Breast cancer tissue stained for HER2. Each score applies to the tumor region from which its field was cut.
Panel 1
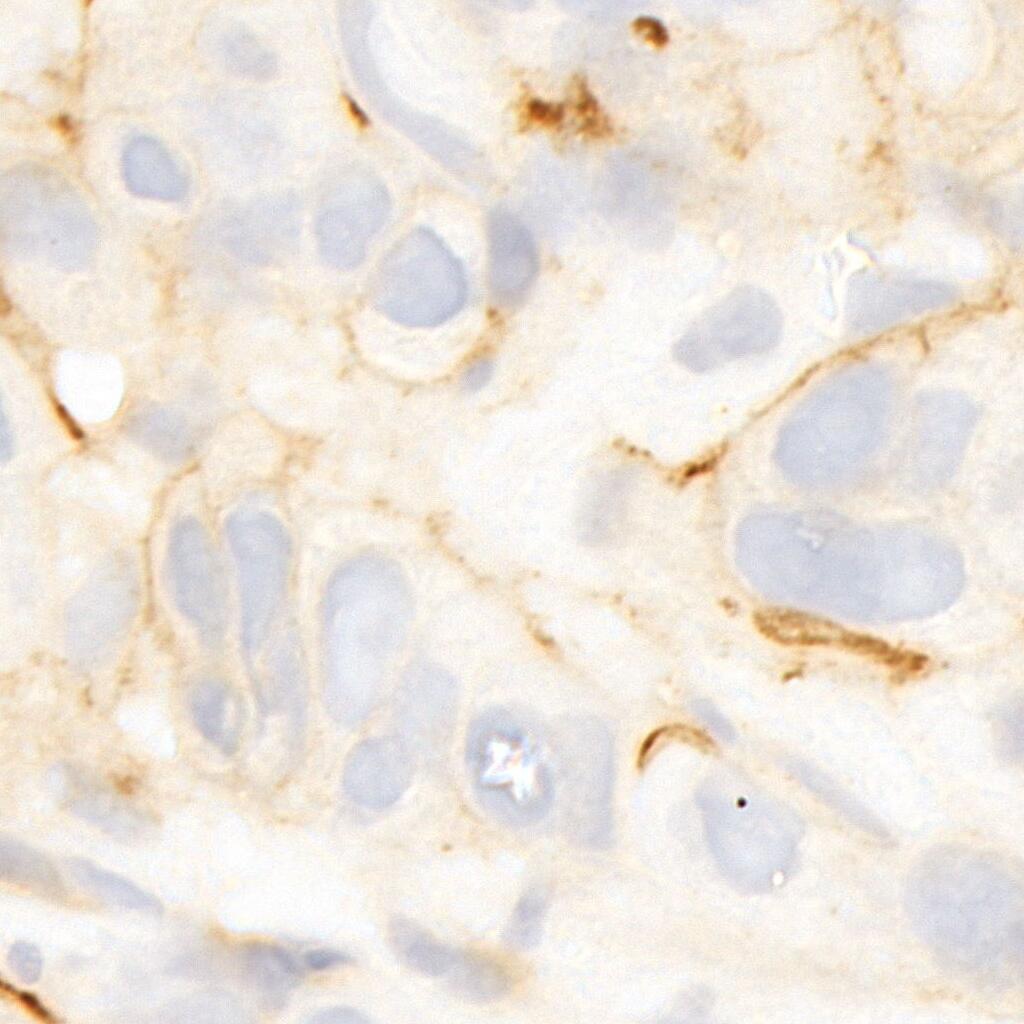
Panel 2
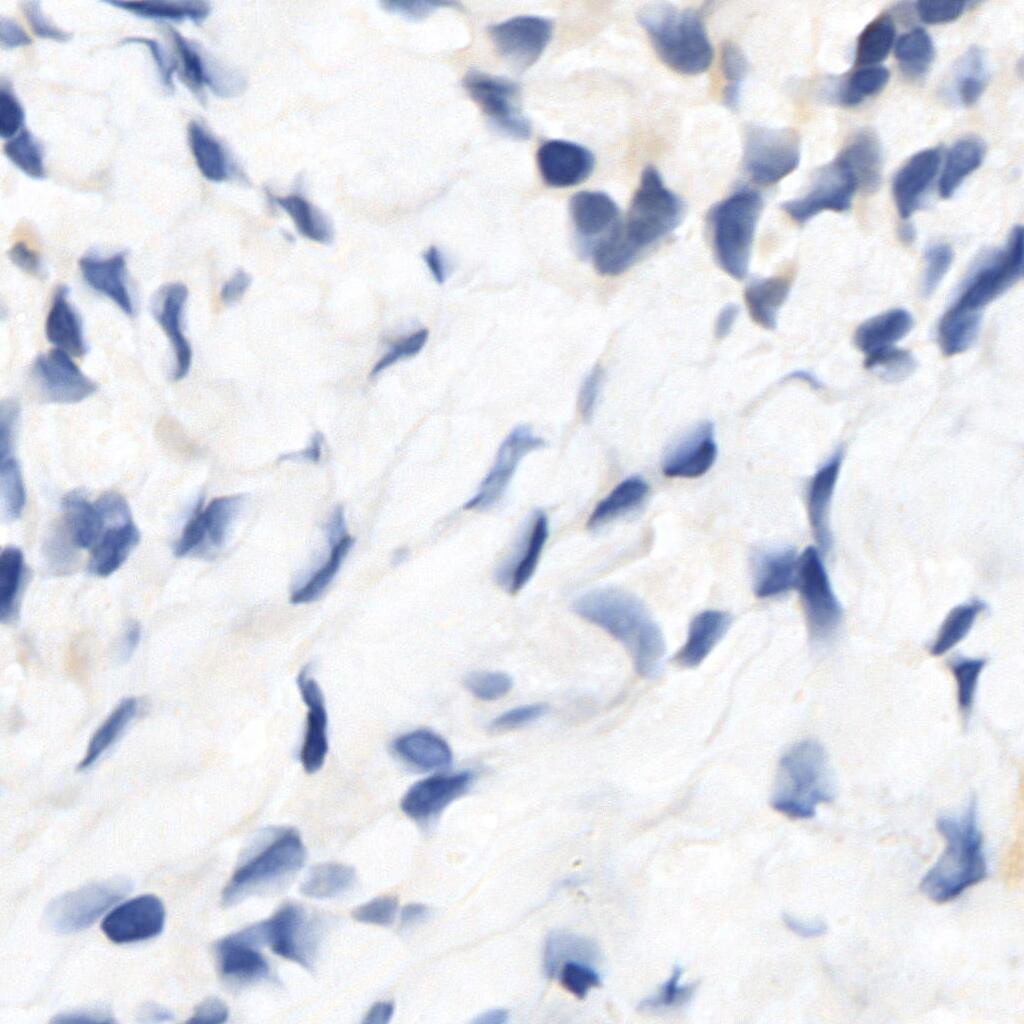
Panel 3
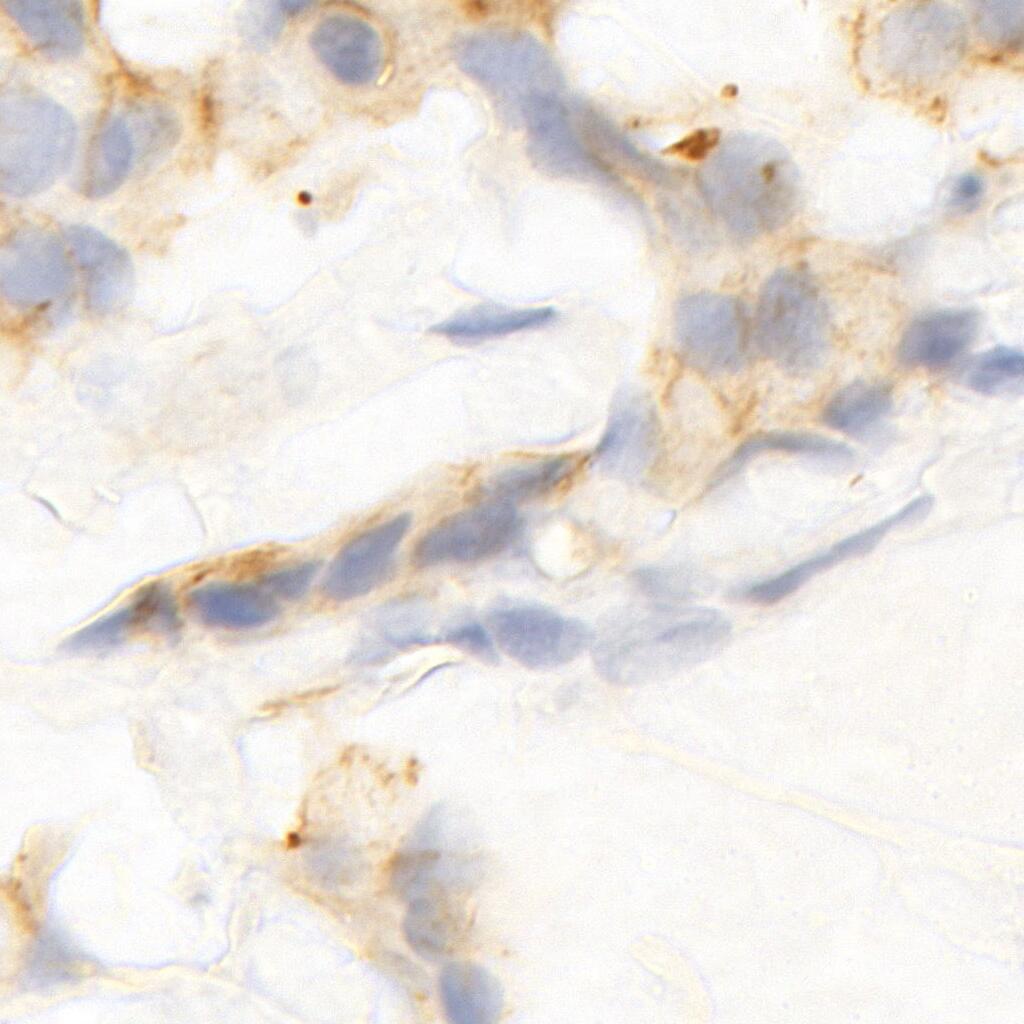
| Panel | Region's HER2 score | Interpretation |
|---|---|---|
| 1 | 1+ | negative |
| 2 | 0 | negative |
| 3 | 1+ | negative |